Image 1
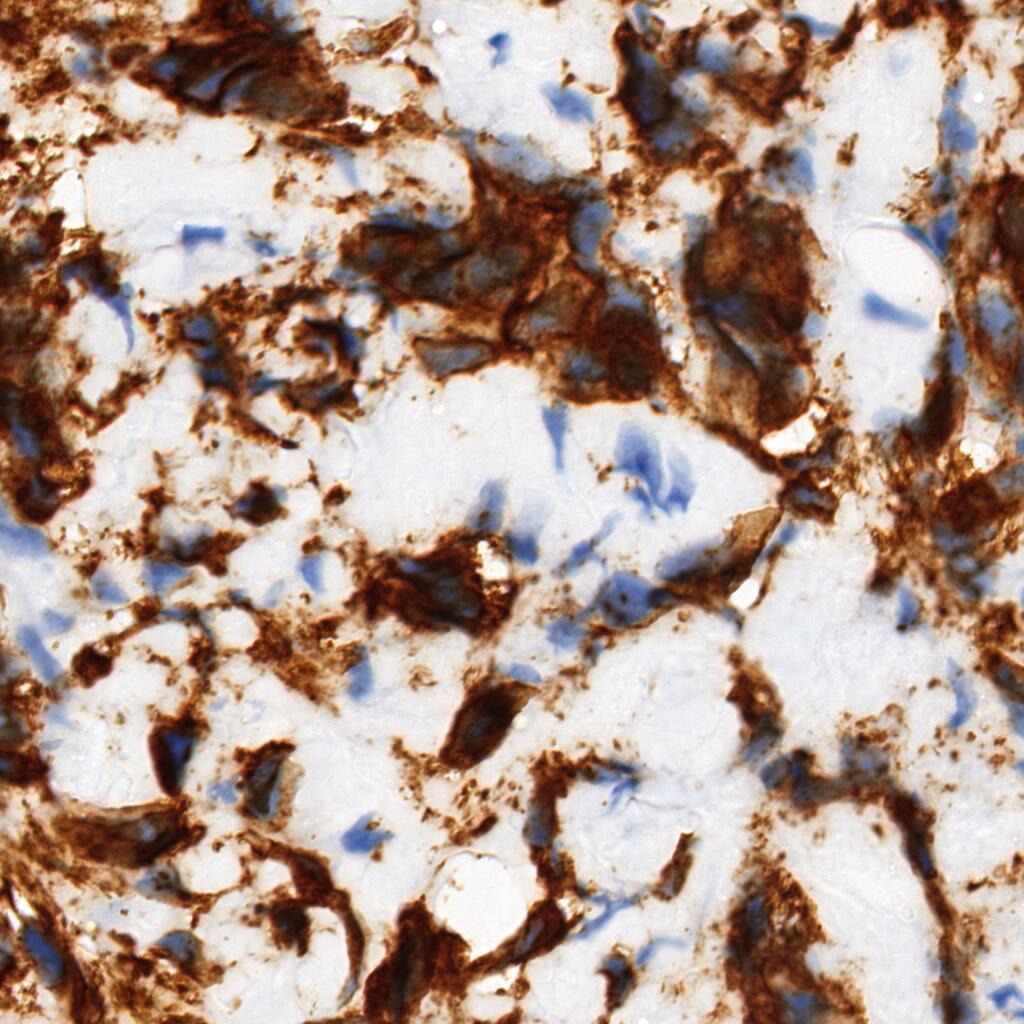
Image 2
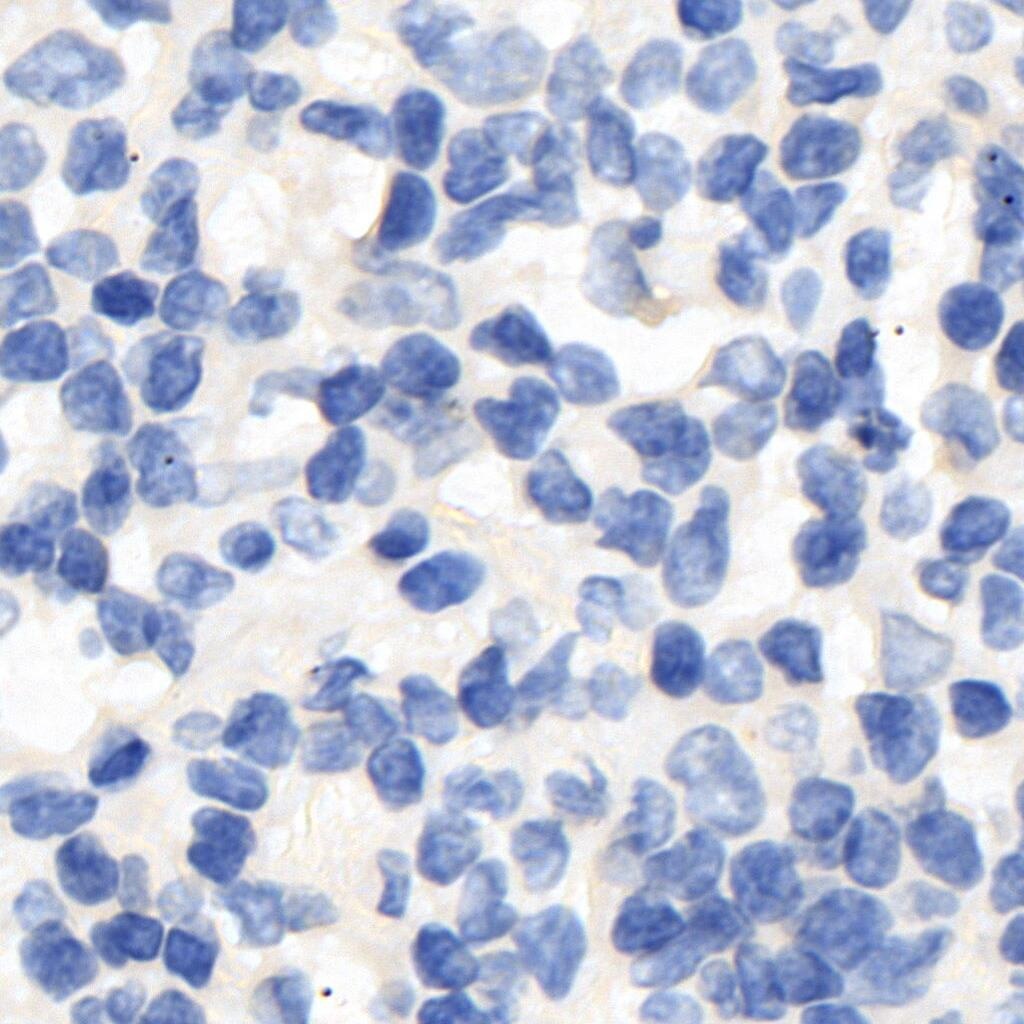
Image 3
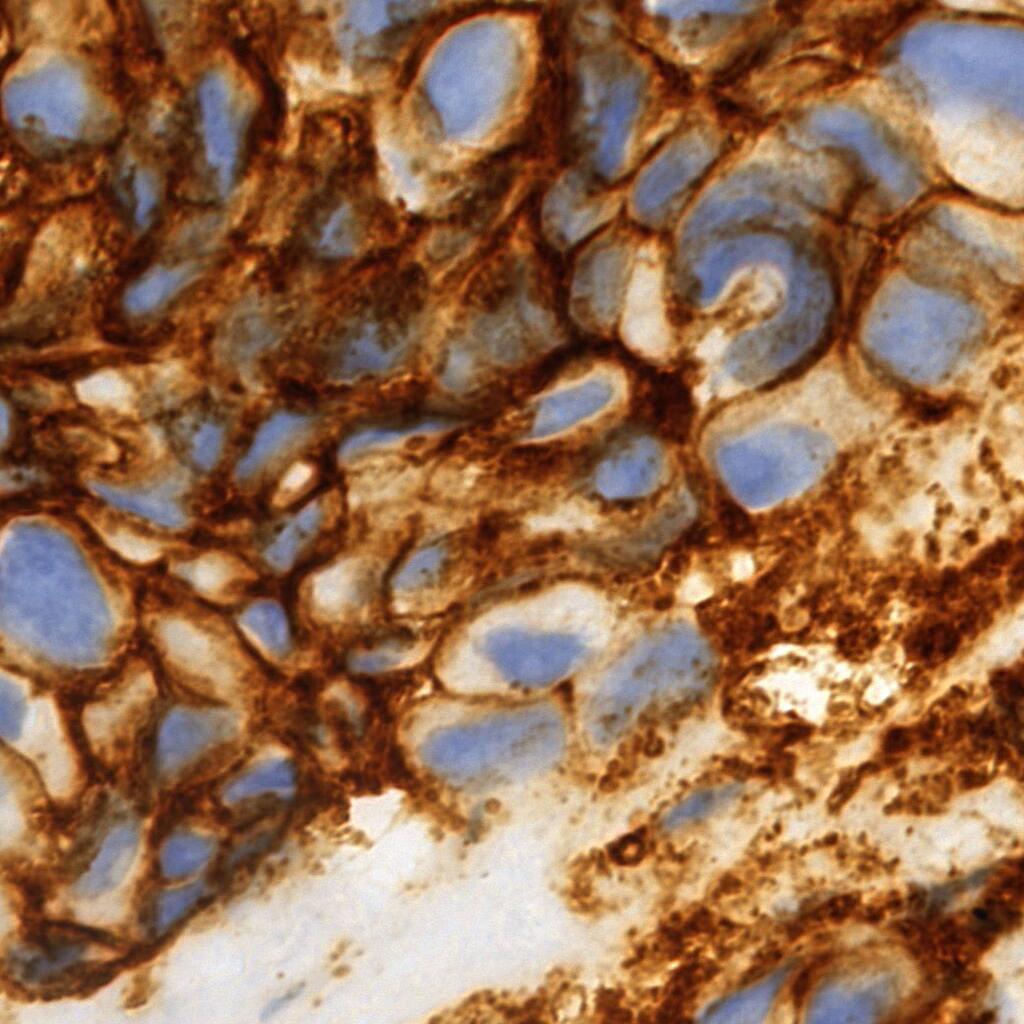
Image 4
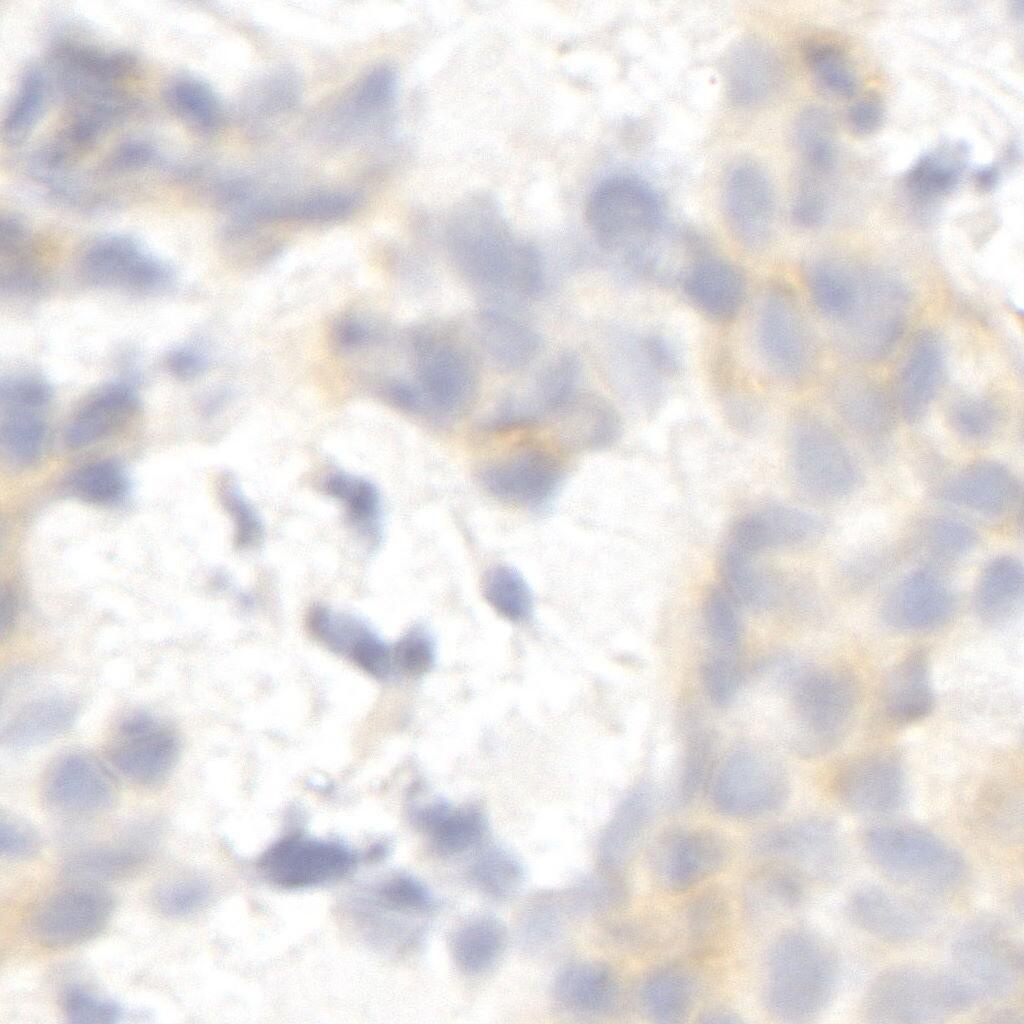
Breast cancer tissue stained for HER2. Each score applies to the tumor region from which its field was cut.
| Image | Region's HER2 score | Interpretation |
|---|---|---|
| 1 | 3+ | positive |
| 2 | 0 | negative |
| 3 | 3+ | positive |
| 4 | 0 | negative |